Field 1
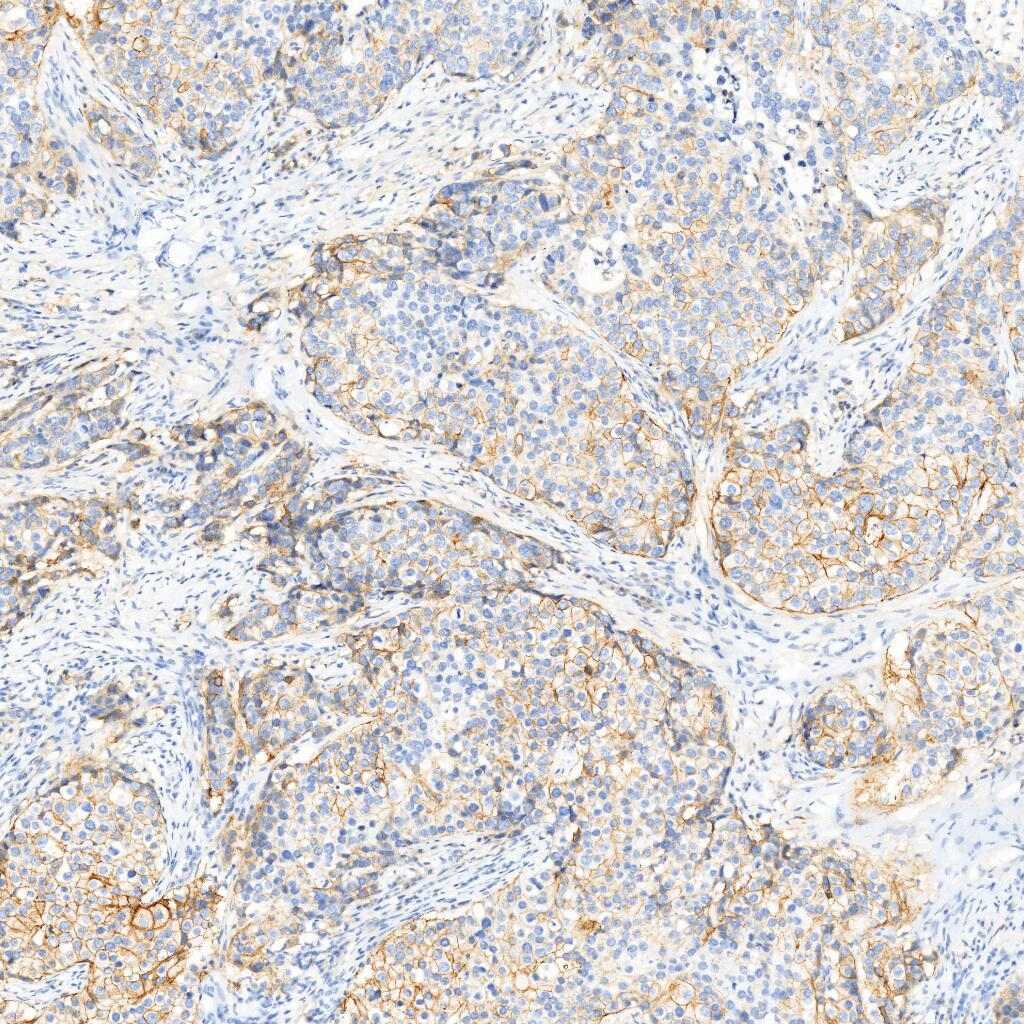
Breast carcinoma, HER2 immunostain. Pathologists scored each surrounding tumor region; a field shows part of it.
The region is equivocal for HER2 by immunohistochemistry (score 2+). One field does not decide a patient's score, which is read over all tumor cells in the specimen.
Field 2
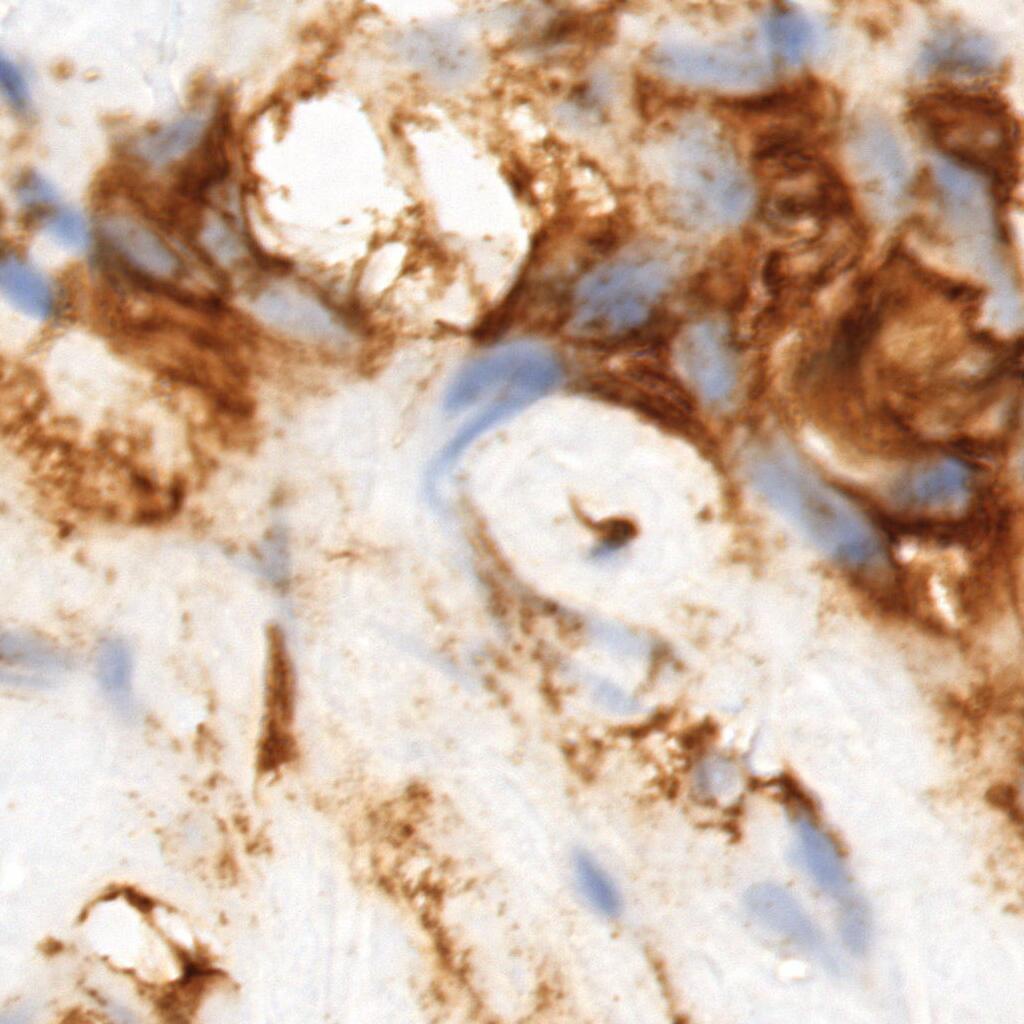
The region scores 3+, a score defined as strong, complete circumferential membrane staining in more than 10% of tumor cells. The result is positive.